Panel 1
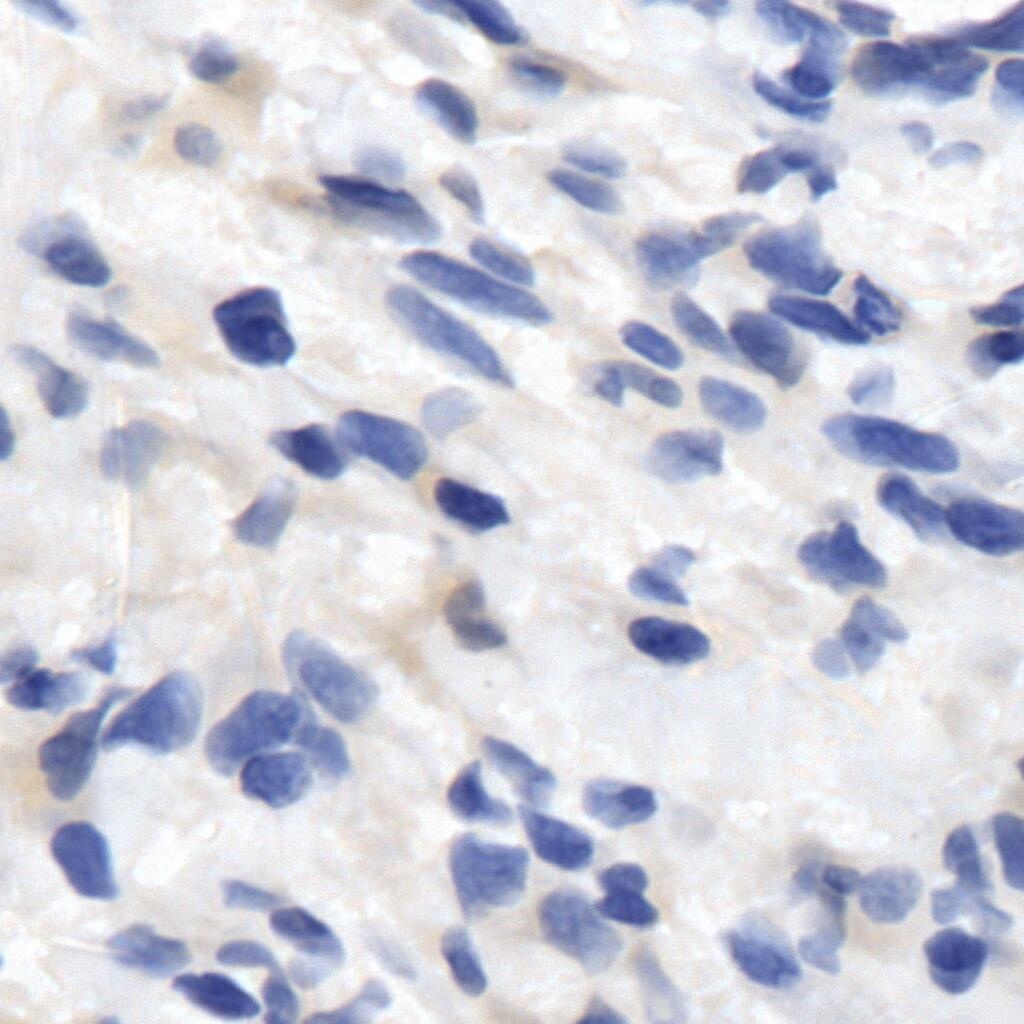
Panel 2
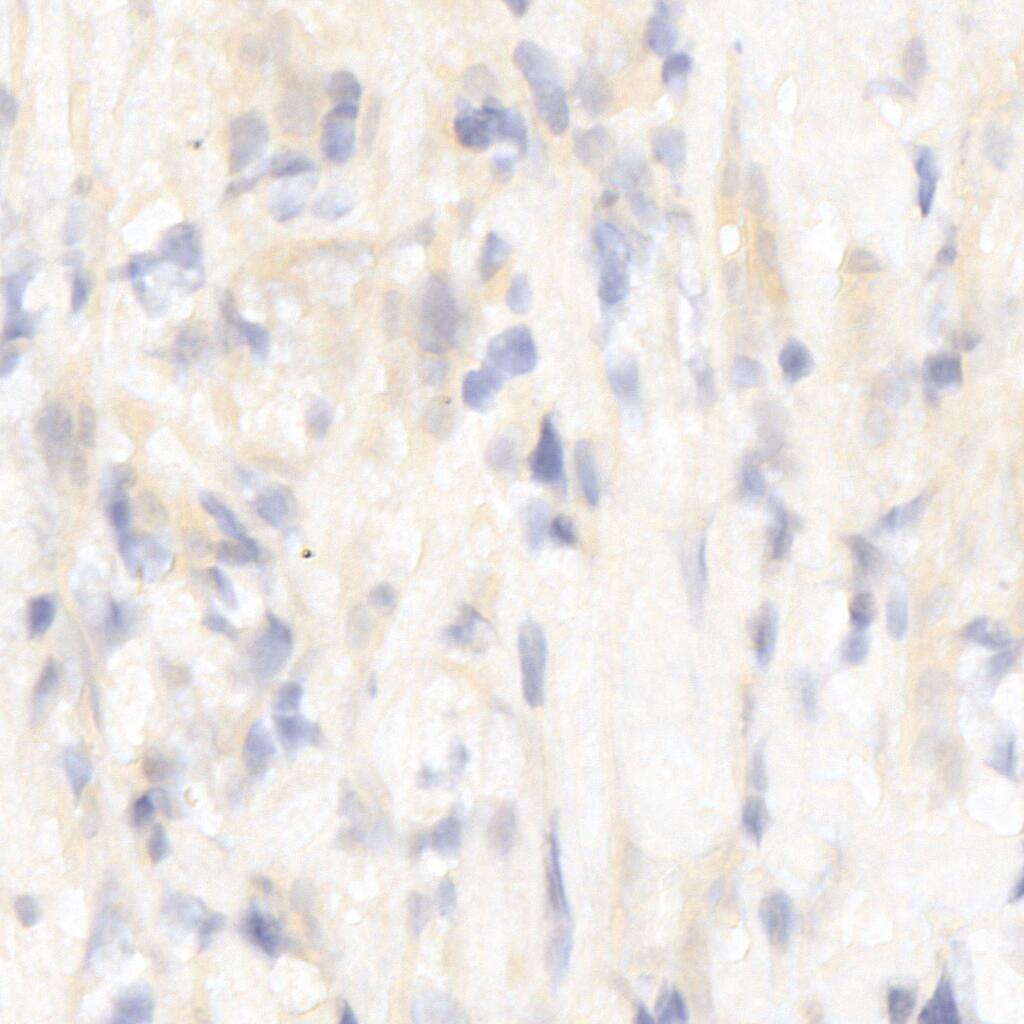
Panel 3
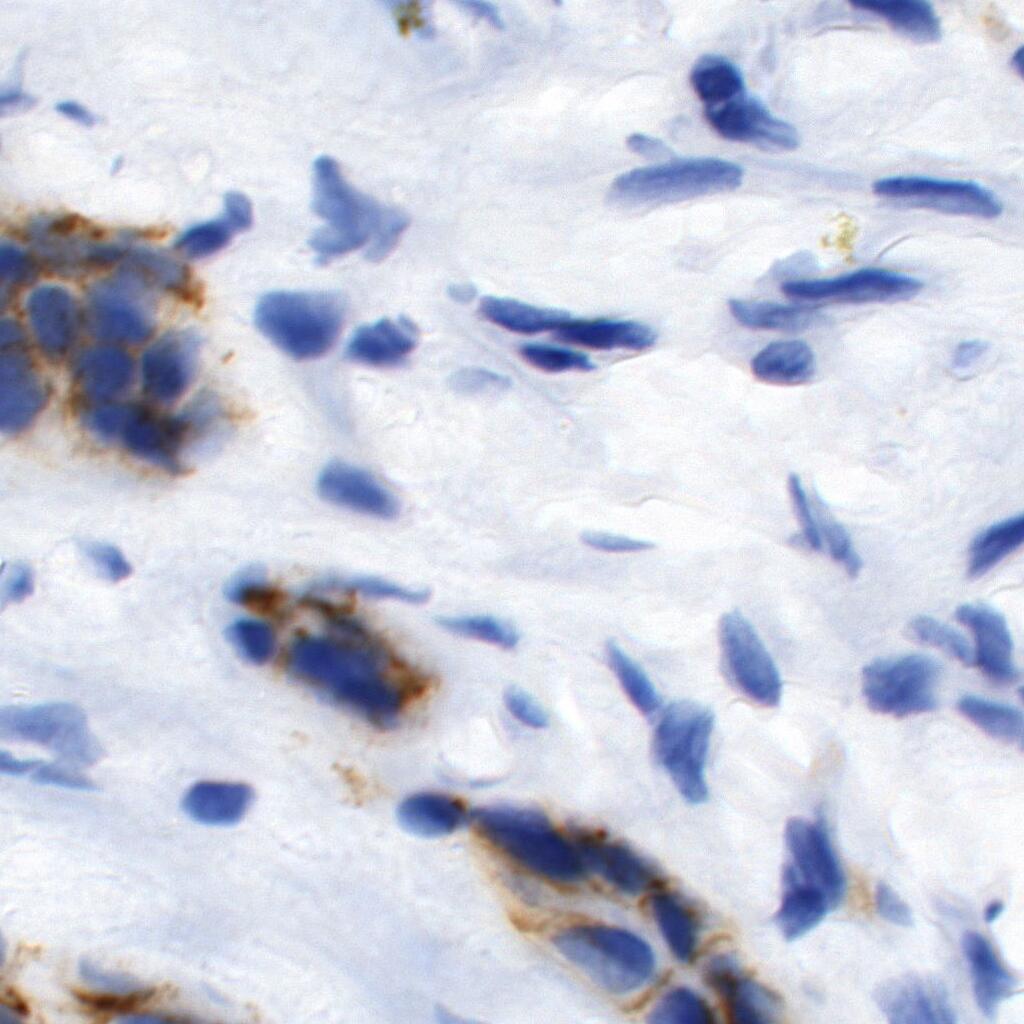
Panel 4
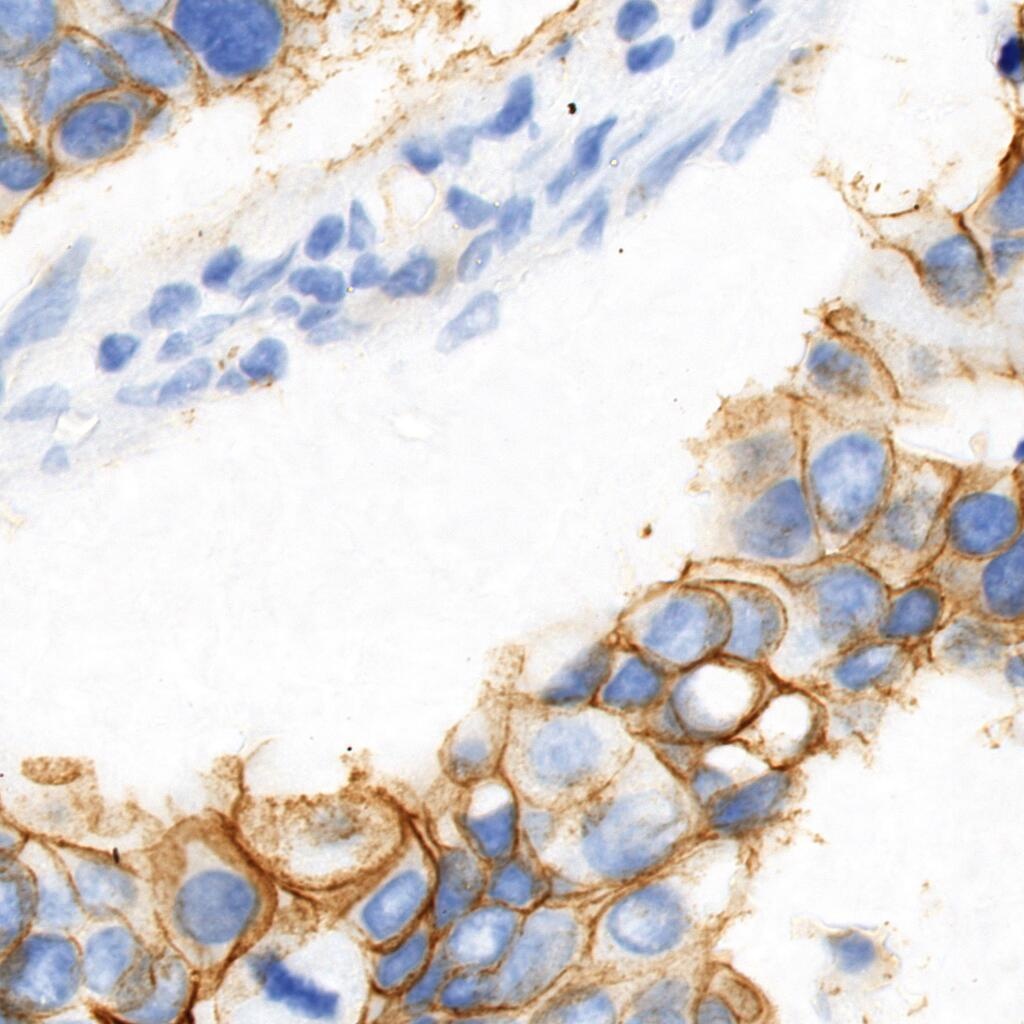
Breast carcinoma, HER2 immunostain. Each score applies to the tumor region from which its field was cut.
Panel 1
Region's HER2 IHC score: 0, negative.
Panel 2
The region is negative for HER2 by immunohistochemistry (score 0).
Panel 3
The region scores 1+, a score defined as faint or weak, incomplete membrane staining. The result is negative.
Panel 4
The region is equivocal for HER2 by immunohistochemistry (score 2+).